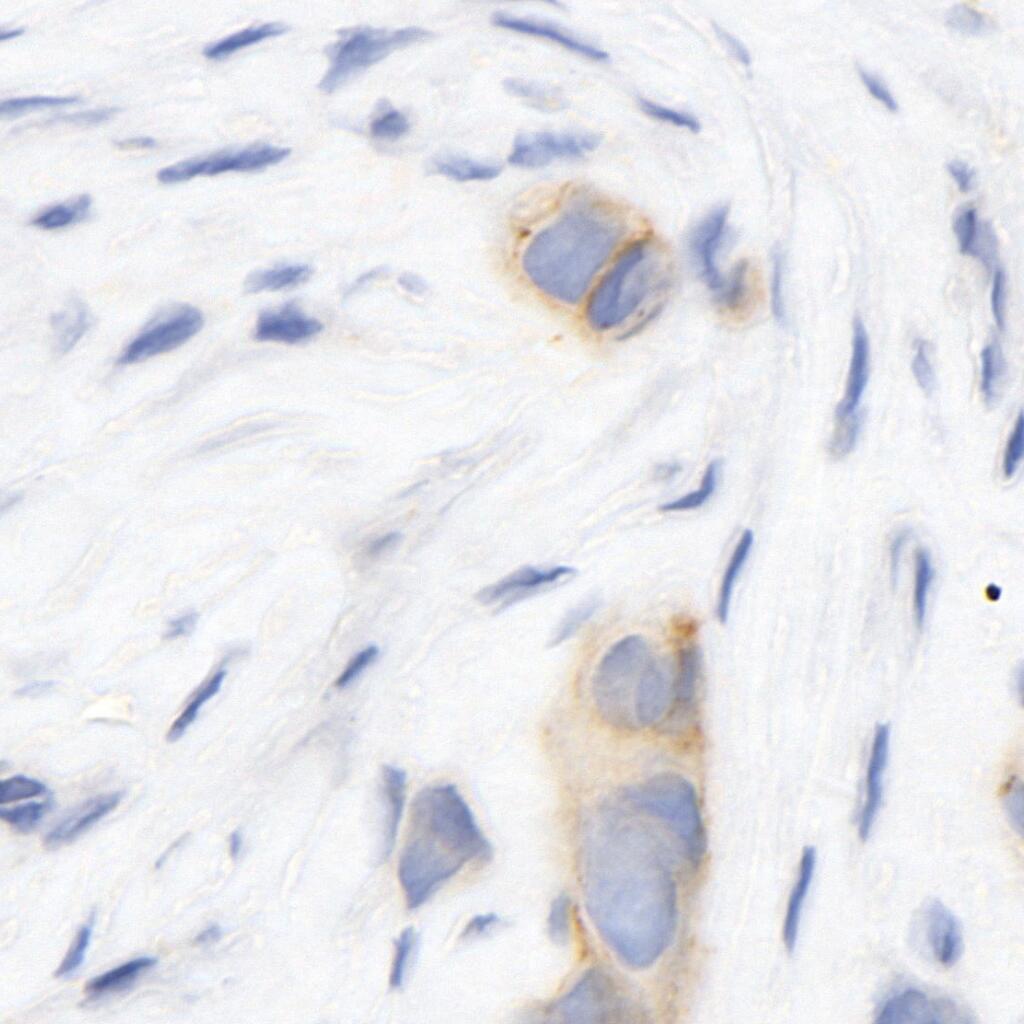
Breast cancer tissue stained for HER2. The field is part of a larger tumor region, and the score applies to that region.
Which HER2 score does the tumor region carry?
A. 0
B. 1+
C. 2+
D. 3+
B. 1+